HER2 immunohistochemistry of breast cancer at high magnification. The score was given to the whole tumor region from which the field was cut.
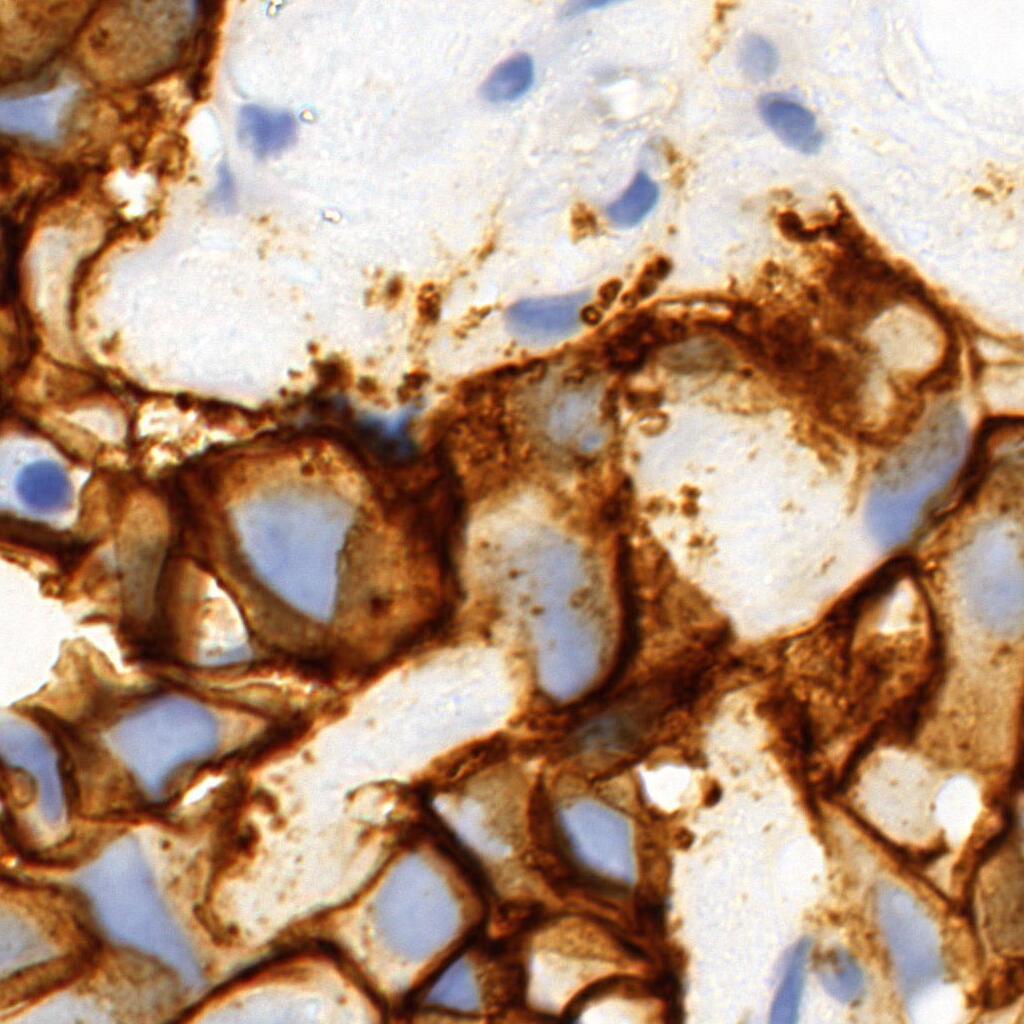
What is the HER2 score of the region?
HER2 score of the region: 3+, positive.